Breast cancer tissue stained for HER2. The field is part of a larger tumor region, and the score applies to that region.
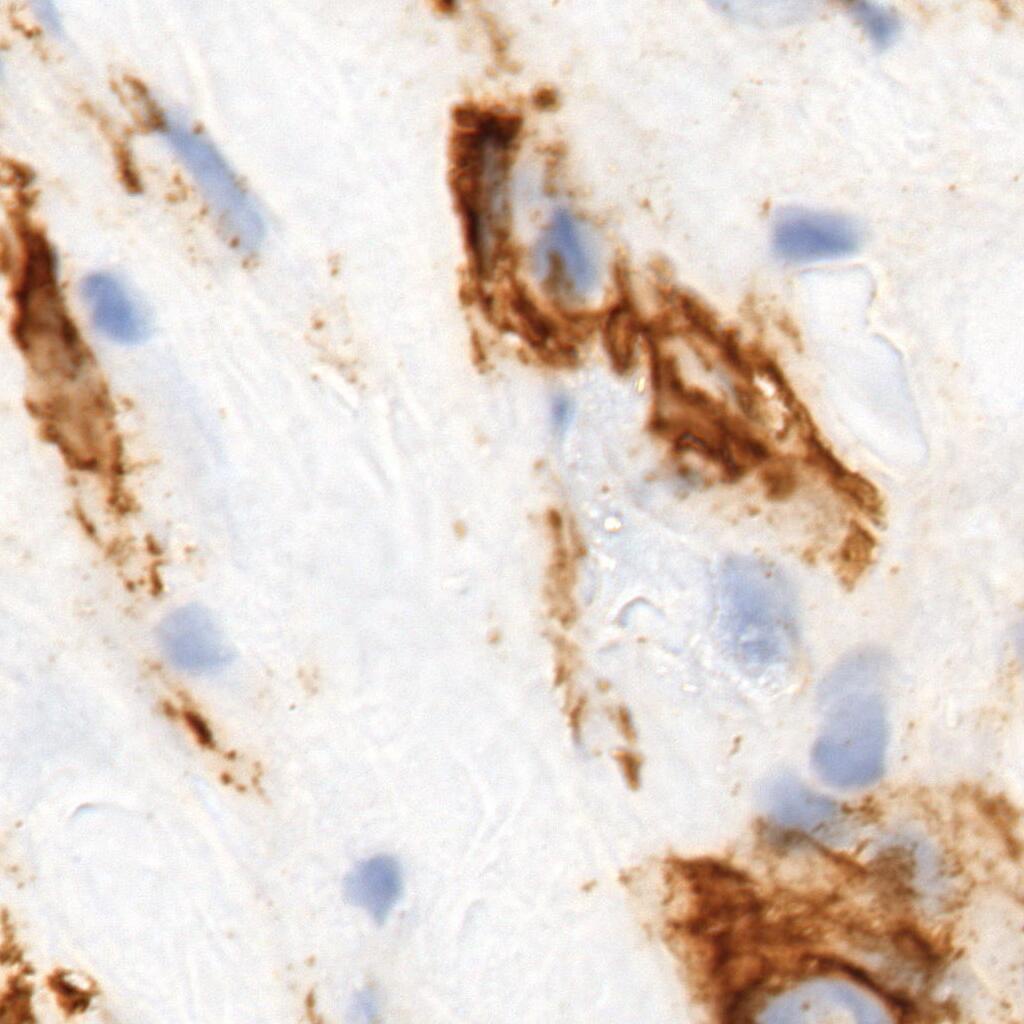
IHC score of the tumor region: 3+, positive.